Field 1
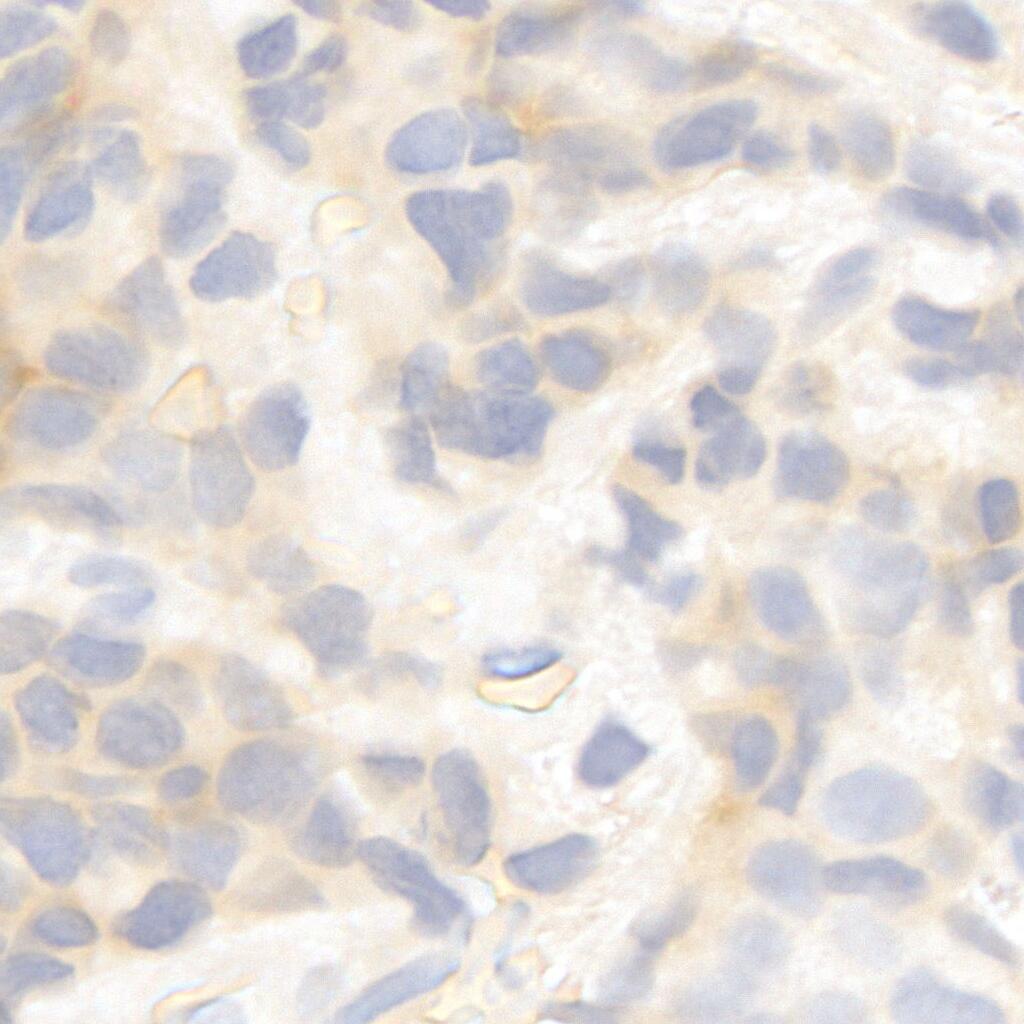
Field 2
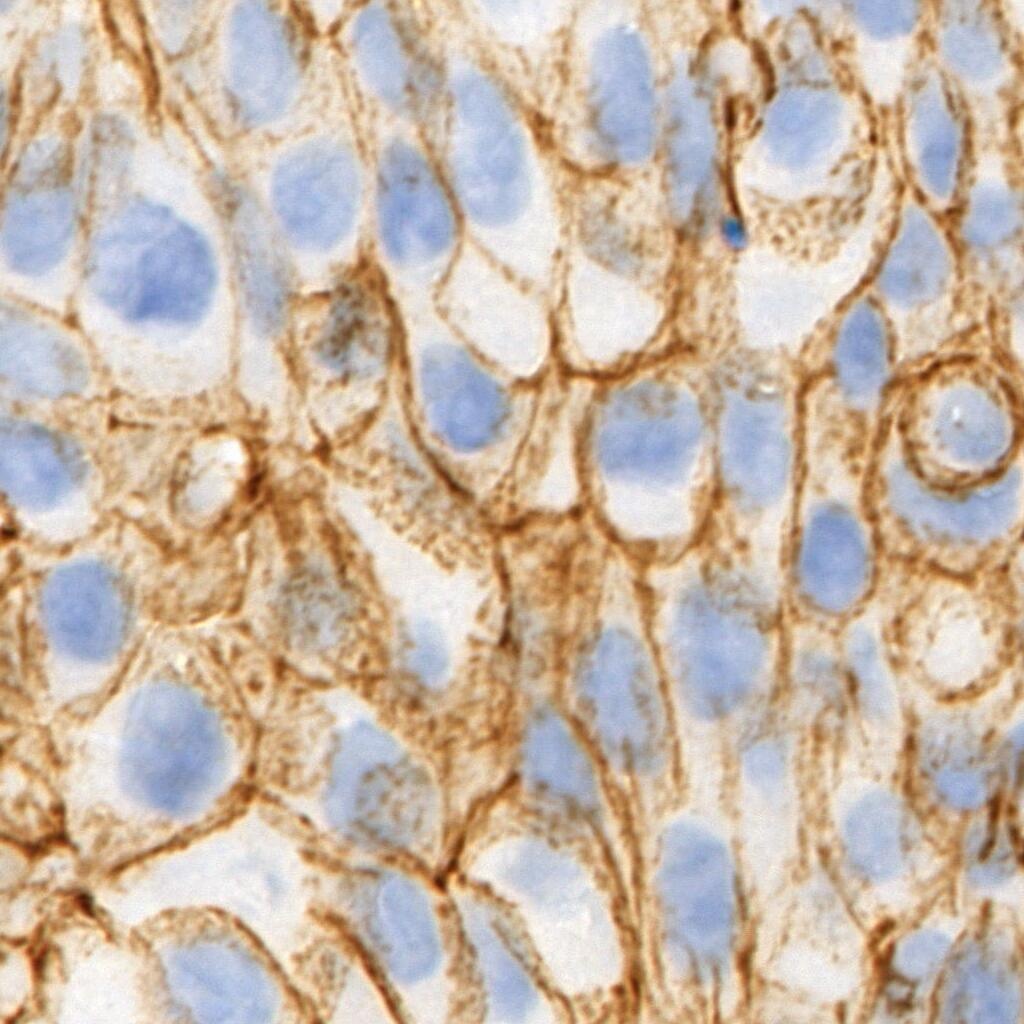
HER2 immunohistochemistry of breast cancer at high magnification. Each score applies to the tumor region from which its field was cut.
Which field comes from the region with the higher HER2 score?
The region of Field 2 (2+) scores higher than the region of Field 1 (0).
Field 1: negative.
Field 2: equivocal.